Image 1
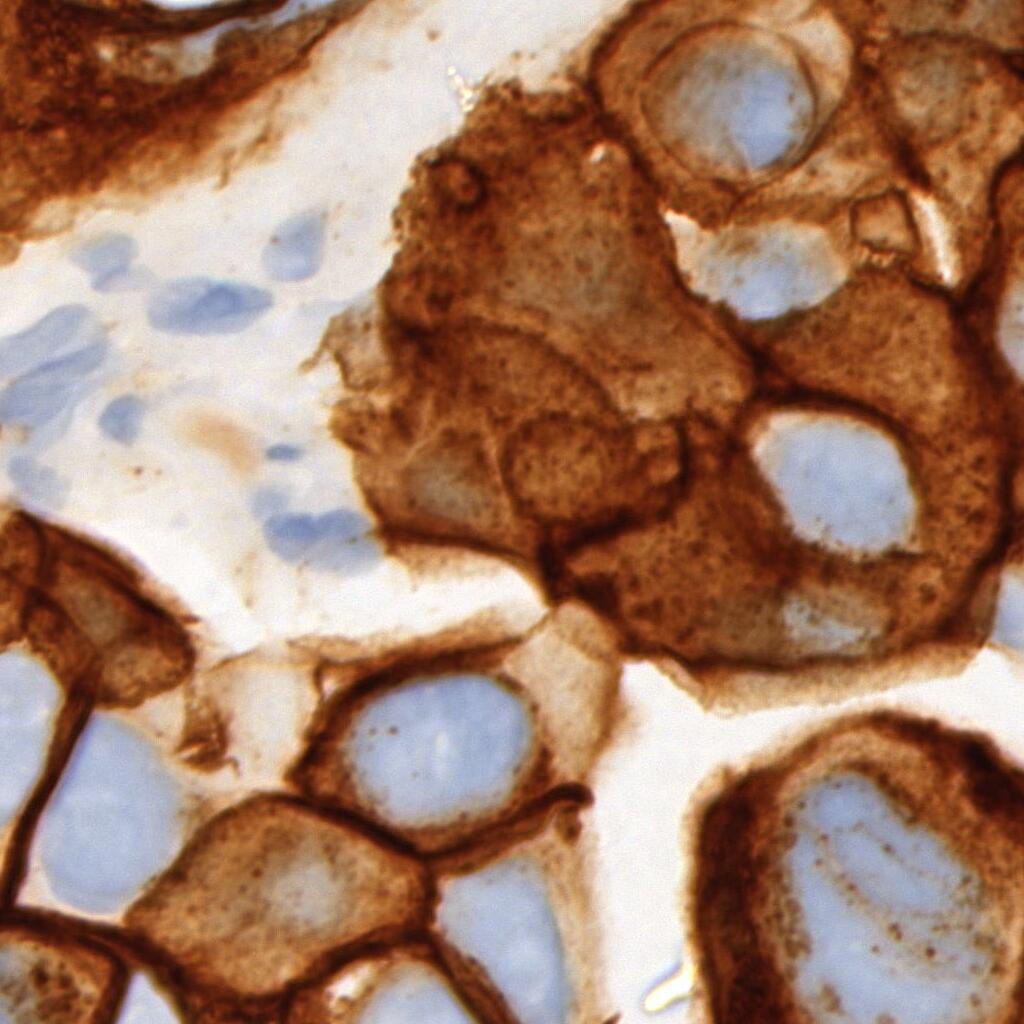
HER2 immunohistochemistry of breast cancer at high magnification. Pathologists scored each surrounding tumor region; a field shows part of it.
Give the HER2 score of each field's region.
The region scores 3+, a score defined as strong, complete circumferential membrane staining in more than 10% of tumor cells. The result is positive.
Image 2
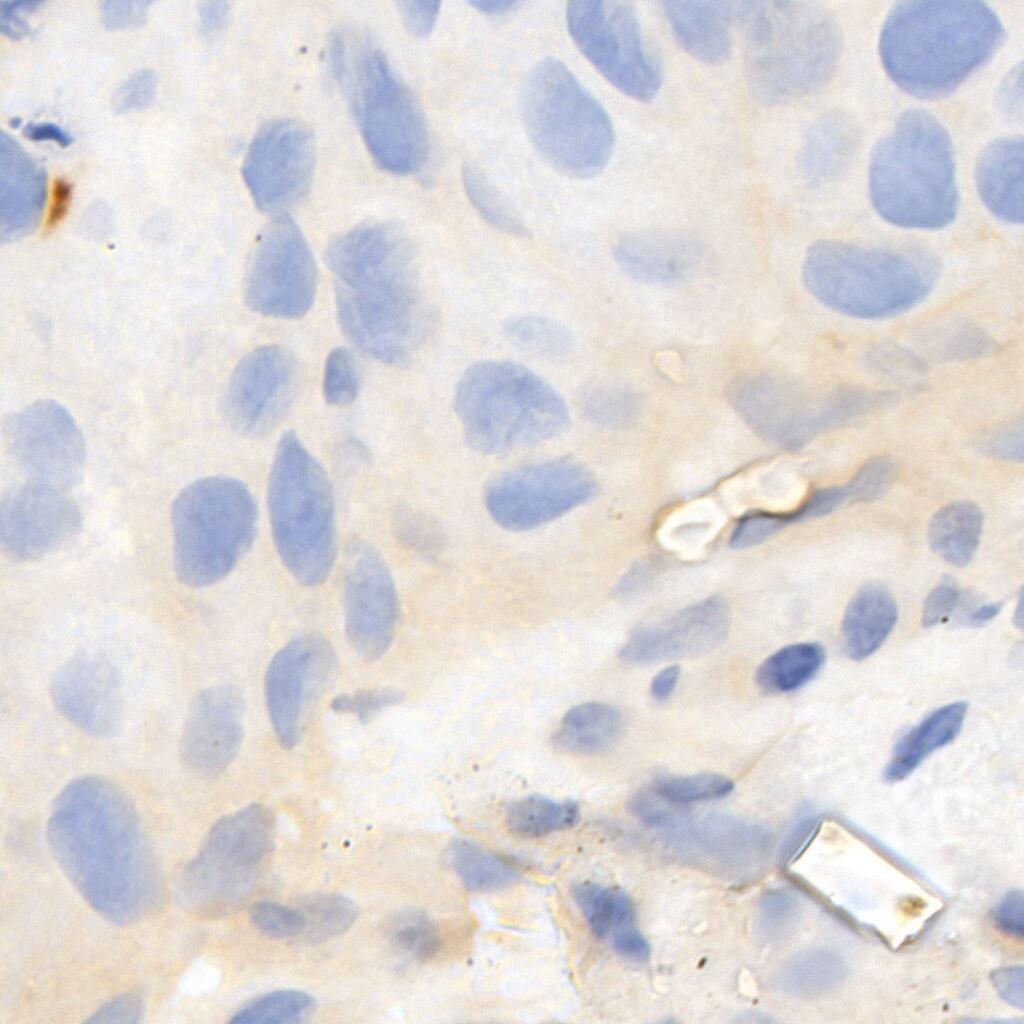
The region scores 0, which is negative.